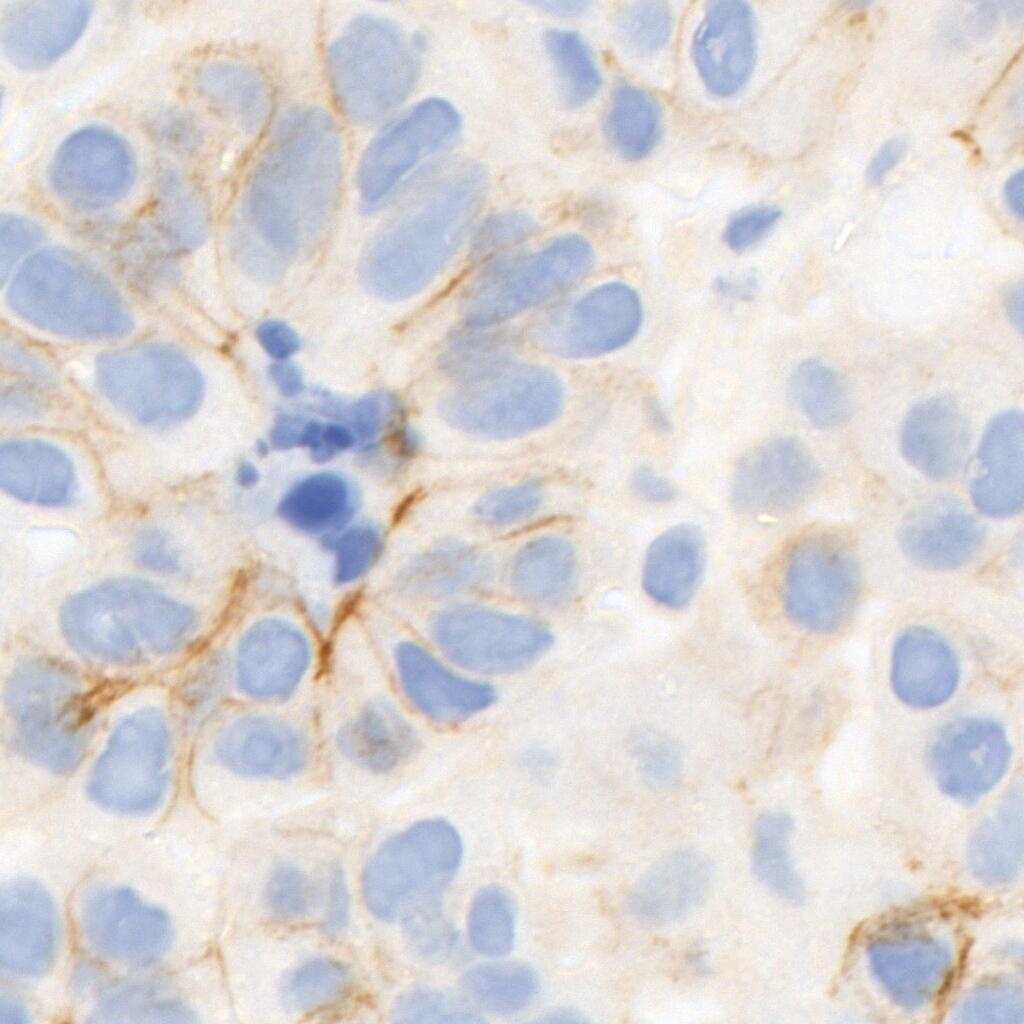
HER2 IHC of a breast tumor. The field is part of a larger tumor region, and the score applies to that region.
The region is negative for HER2 by immunohistochemistry (score 1+).